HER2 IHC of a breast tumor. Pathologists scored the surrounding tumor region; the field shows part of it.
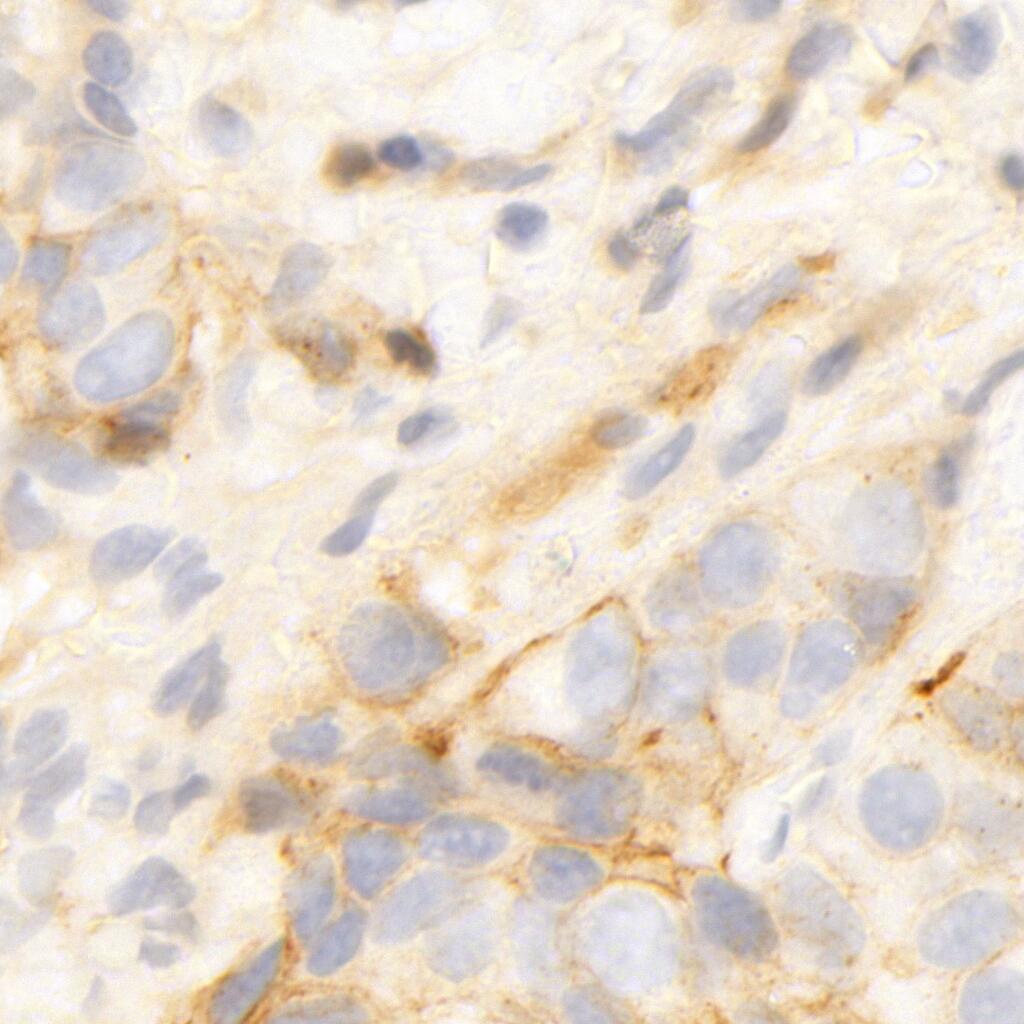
The region is negative for HER2 by immunohistochemistry (score 1+).